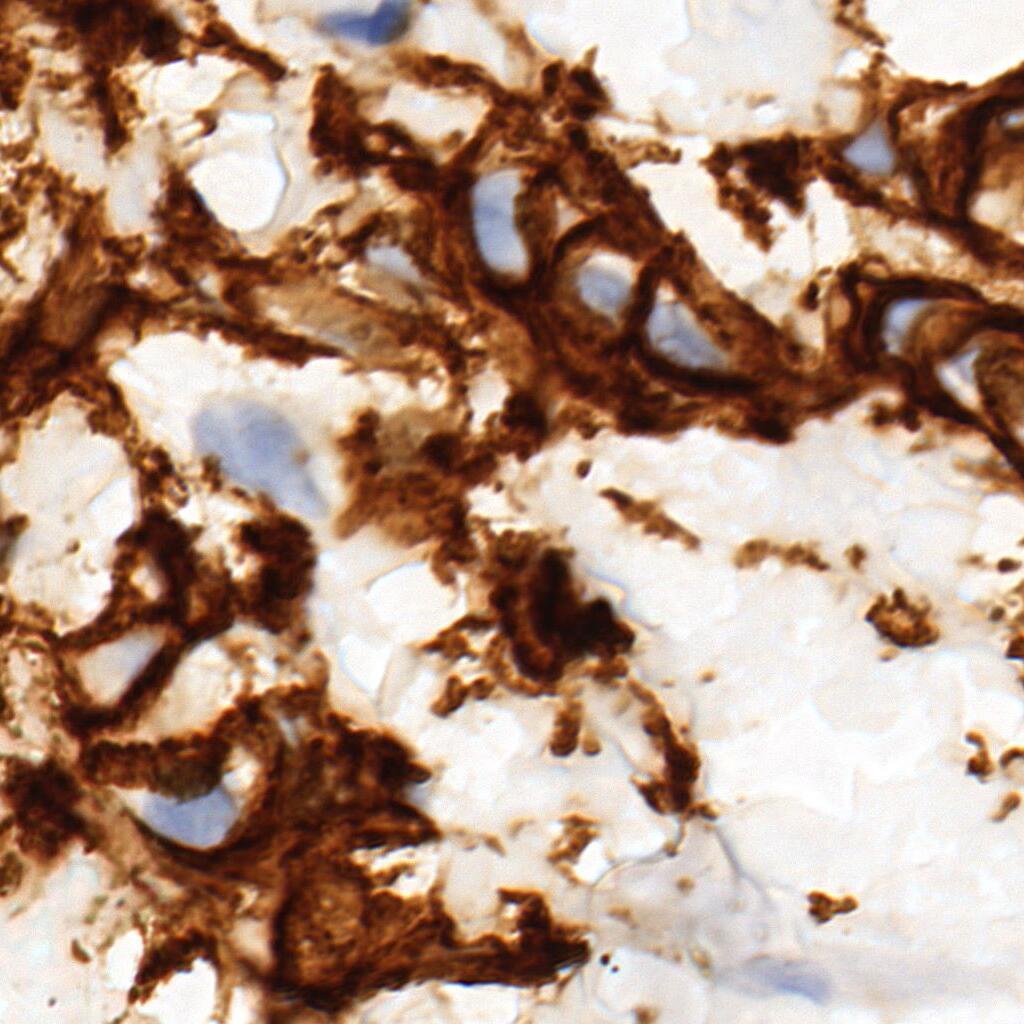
Immunostain for HER2 (ERBB2) on breast carcinoma, high-power view.
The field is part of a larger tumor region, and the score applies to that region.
{"region_her2_score": "3+", "interpretation": "positive"}